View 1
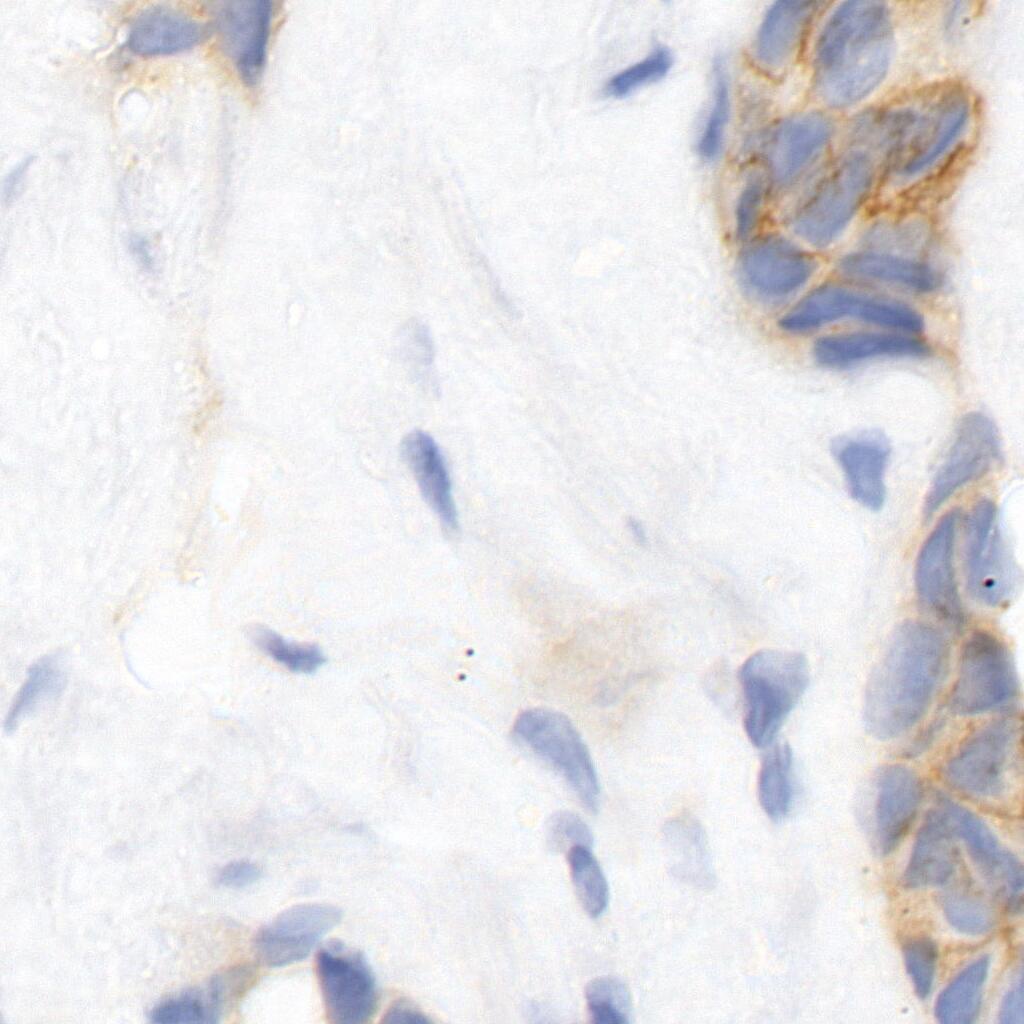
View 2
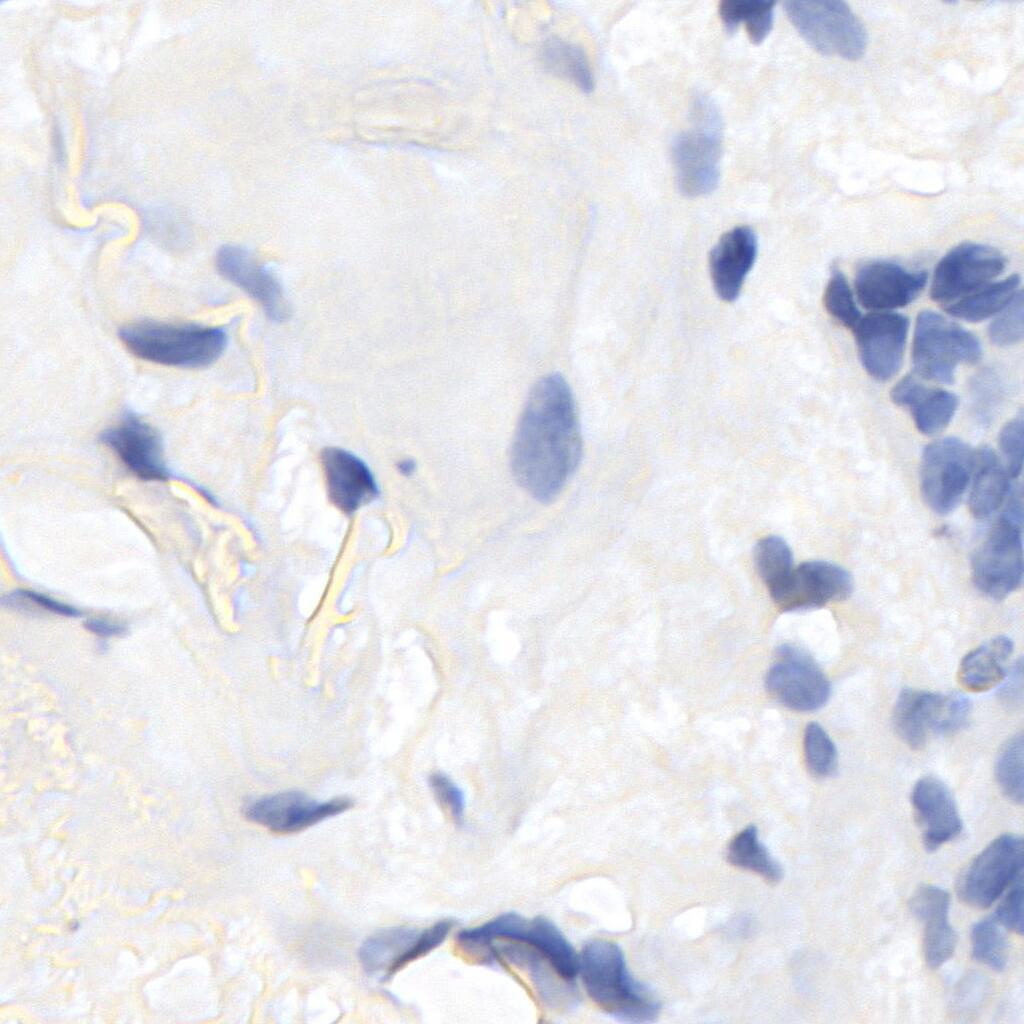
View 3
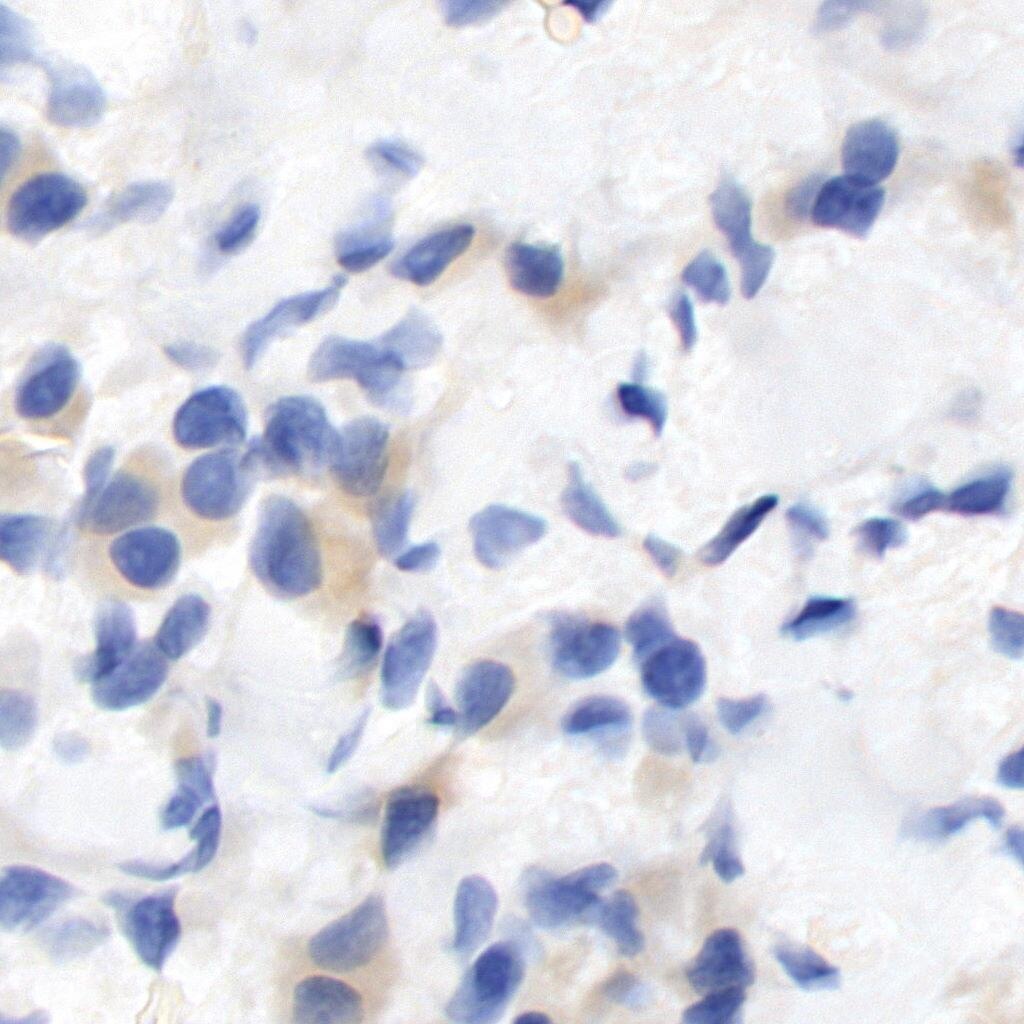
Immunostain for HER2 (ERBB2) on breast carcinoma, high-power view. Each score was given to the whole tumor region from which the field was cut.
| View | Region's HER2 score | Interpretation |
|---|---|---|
| 1 | 1+ | negative |
| 2 | 0 | negative |
| 3 | 0 | negative |